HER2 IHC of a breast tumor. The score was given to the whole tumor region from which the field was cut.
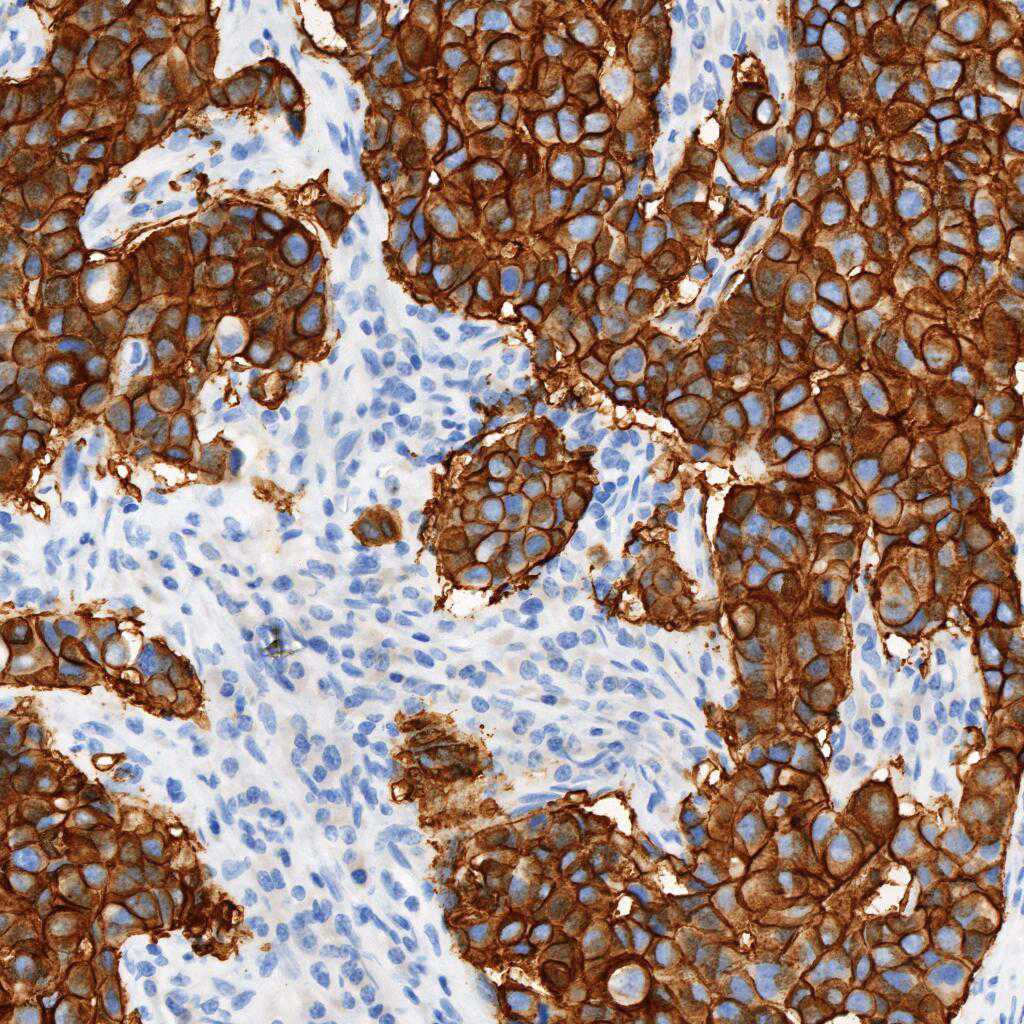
Region's HER2 IHC score: 3+
Interpretation: positive